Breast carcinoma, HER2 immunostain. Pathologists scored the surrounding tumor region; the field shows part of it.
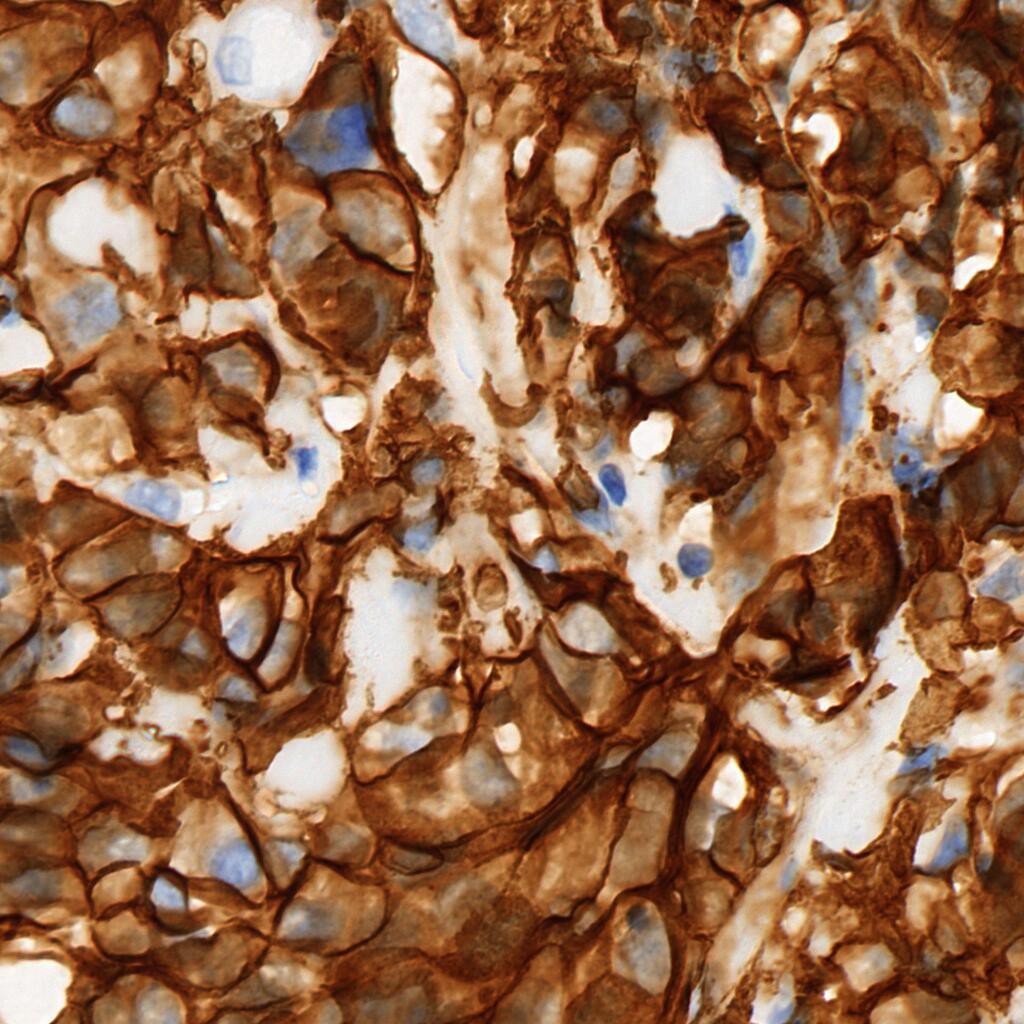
{"region_her2_score": "3+", "interpretation": "positive"}